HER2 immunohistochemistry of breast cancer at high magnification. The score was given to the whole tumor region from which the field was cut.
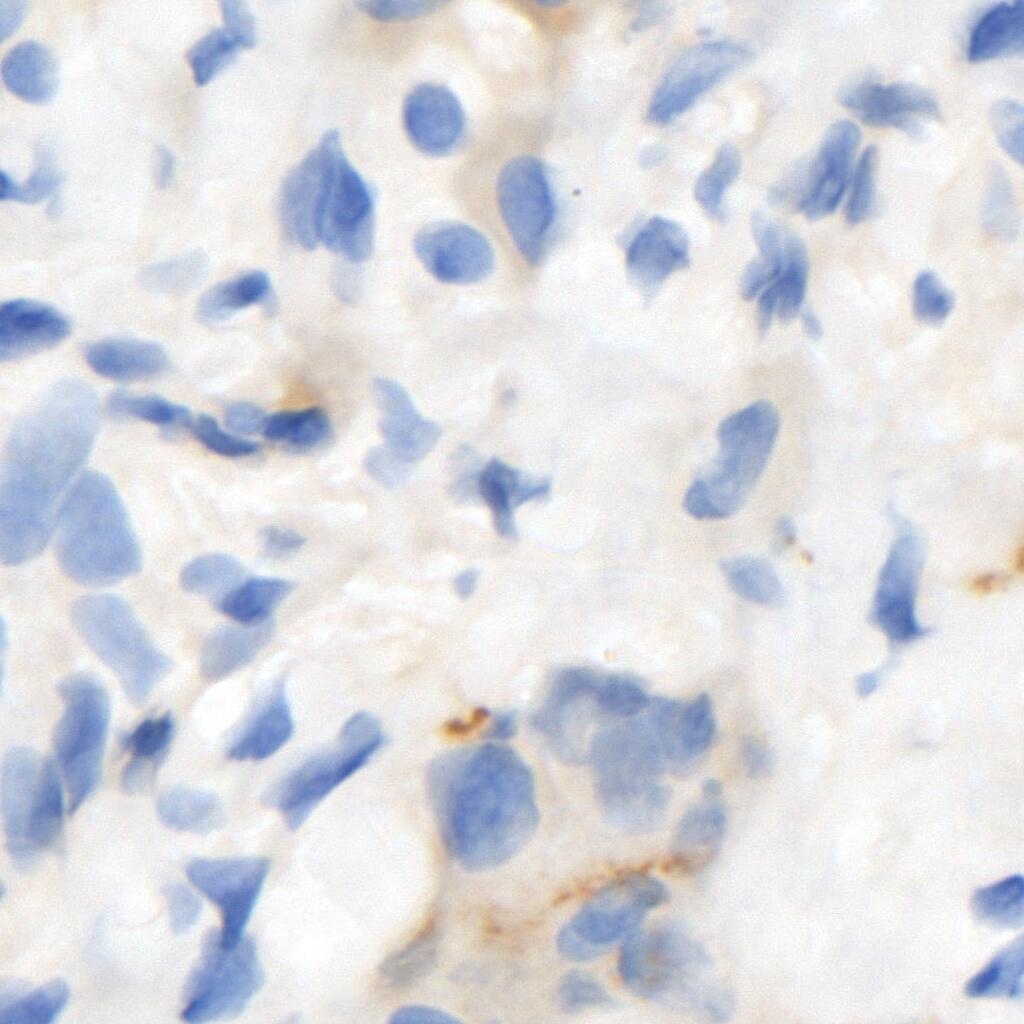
Region's HER2 IHC score: 0, negative.